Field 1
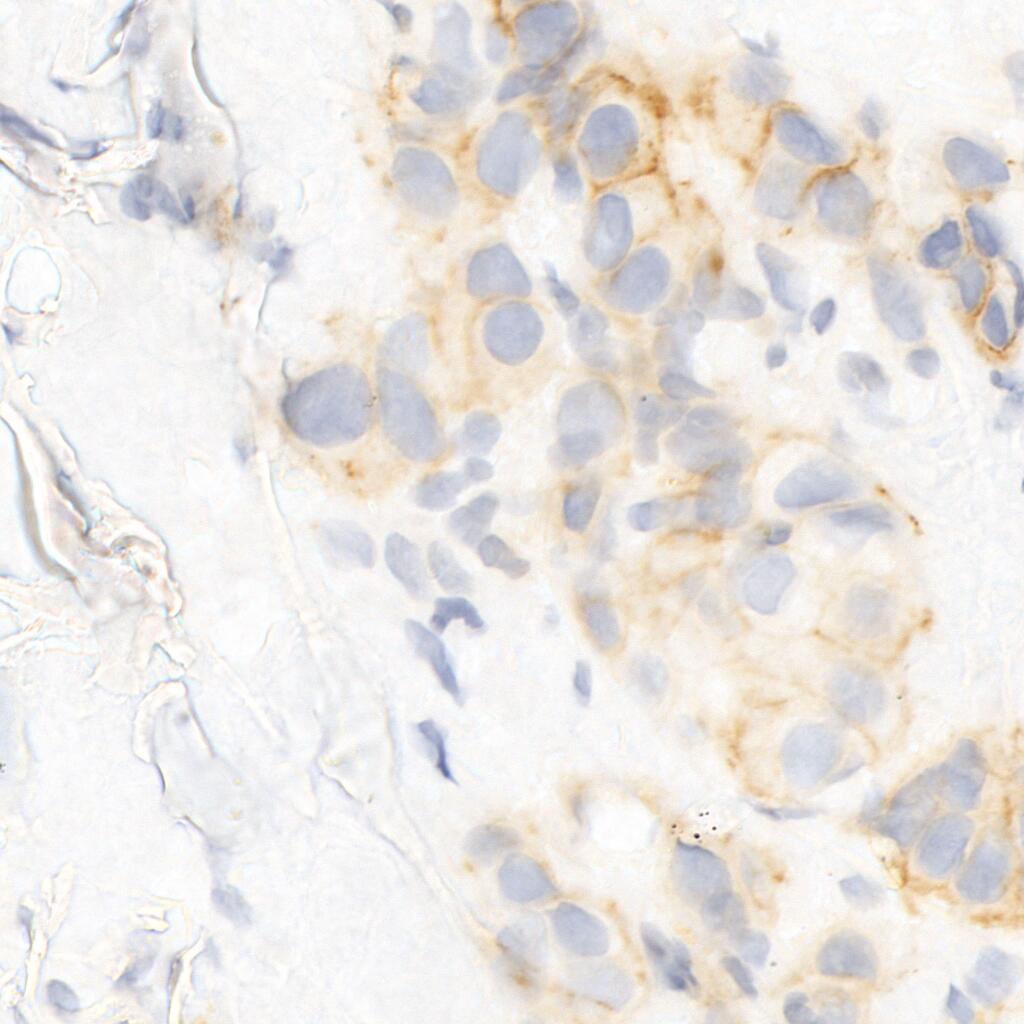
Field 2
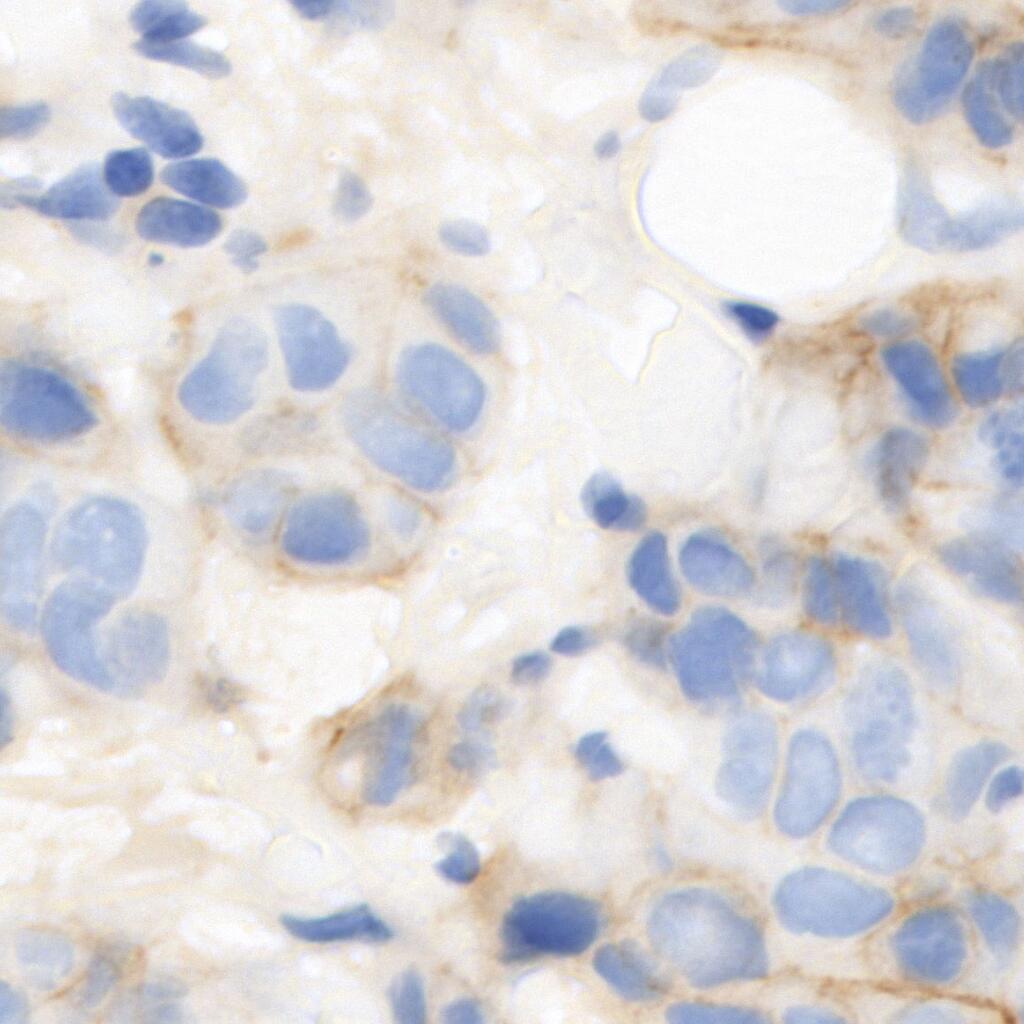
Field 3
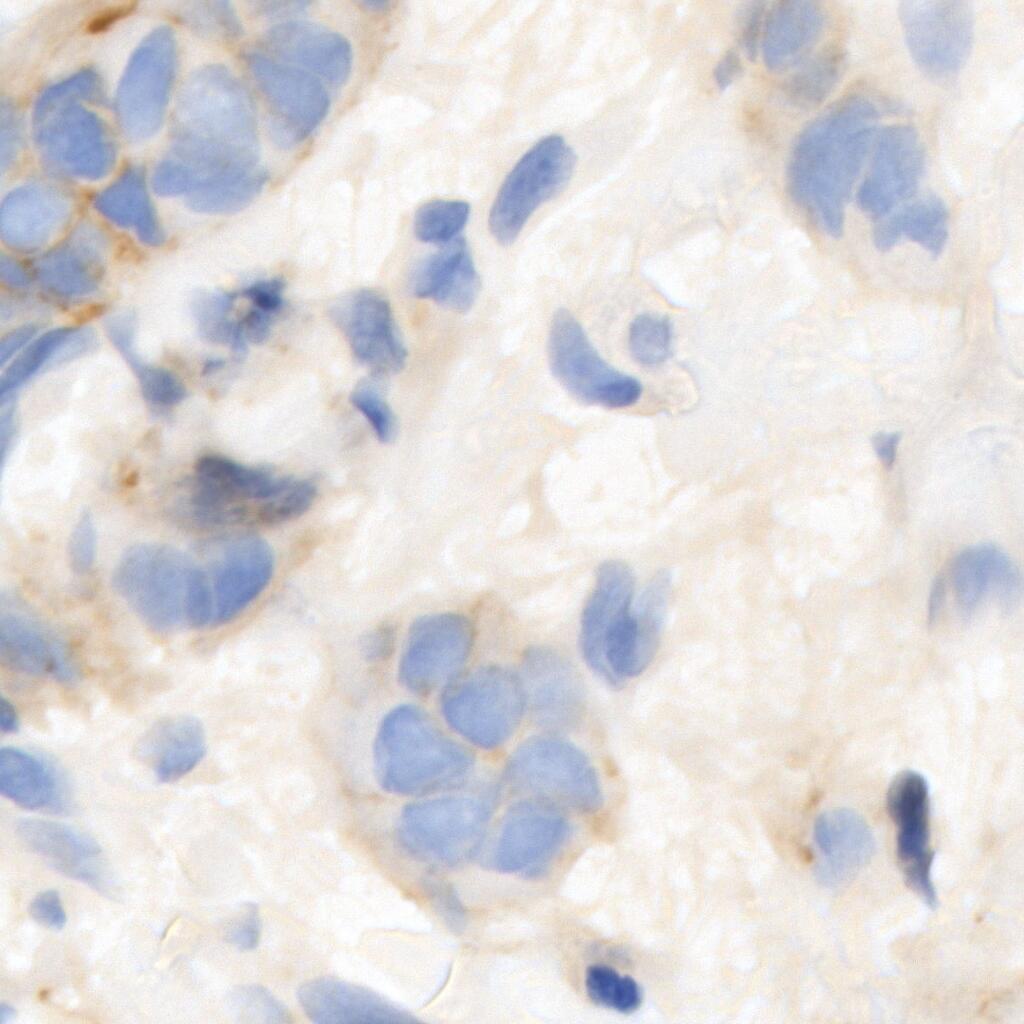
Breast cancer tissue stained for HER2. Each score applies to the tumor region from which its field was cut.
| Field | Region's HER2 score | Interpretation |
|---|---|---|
| 1 | 1+ | negative |
| 2 | 1+ | negative |
| 3 | 1+ | negative |